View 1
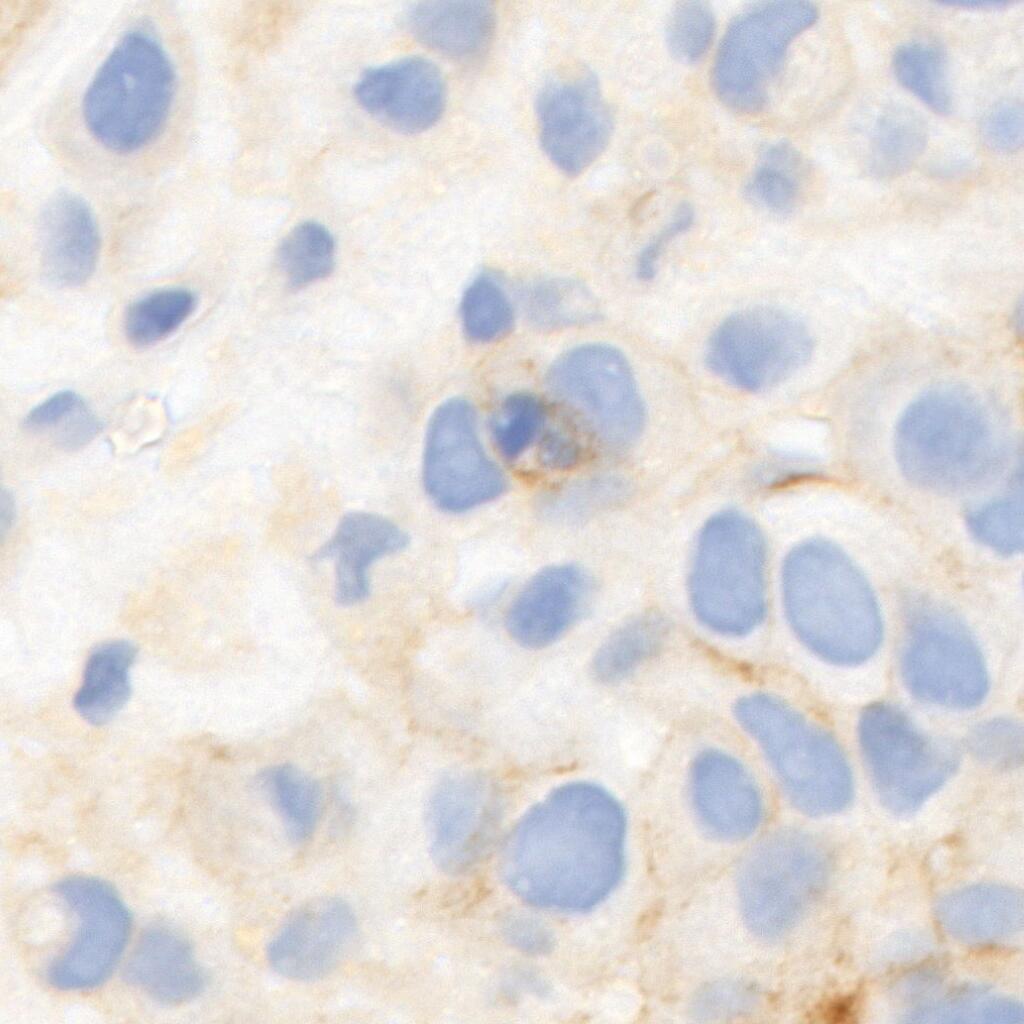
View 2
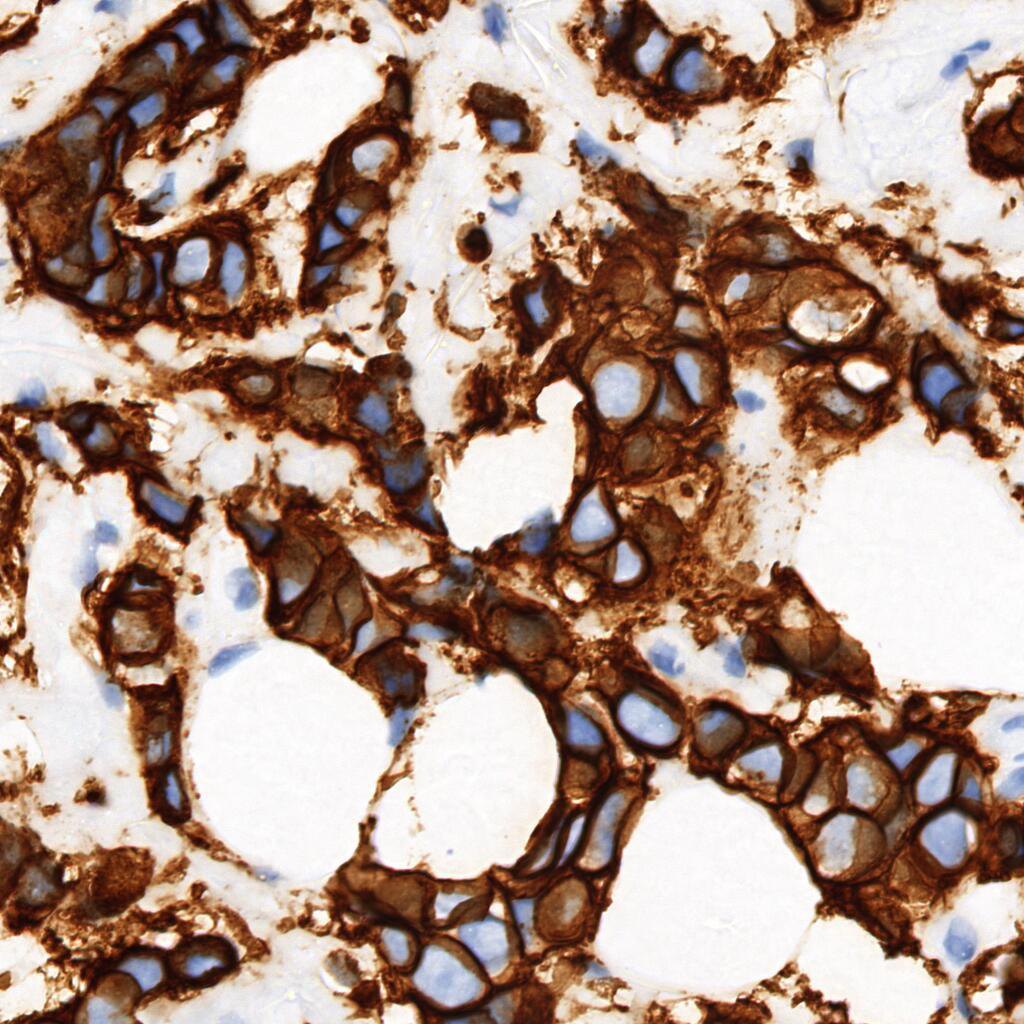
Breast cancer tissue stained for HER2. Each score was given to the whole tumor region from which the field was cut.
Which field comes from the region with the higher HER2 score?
The region of View 2 (3+) scores higher than the region of View 1 (1+).
View 1: negative.
View 2: positive.